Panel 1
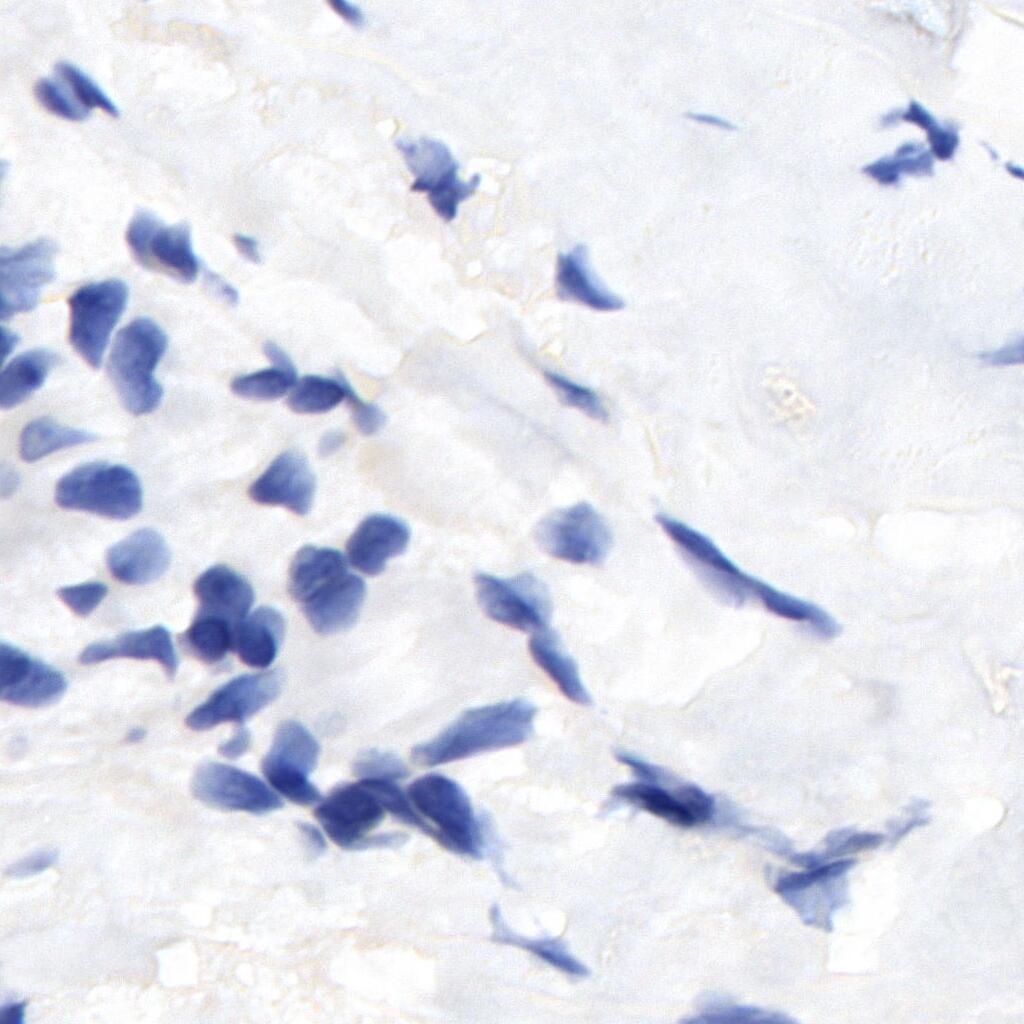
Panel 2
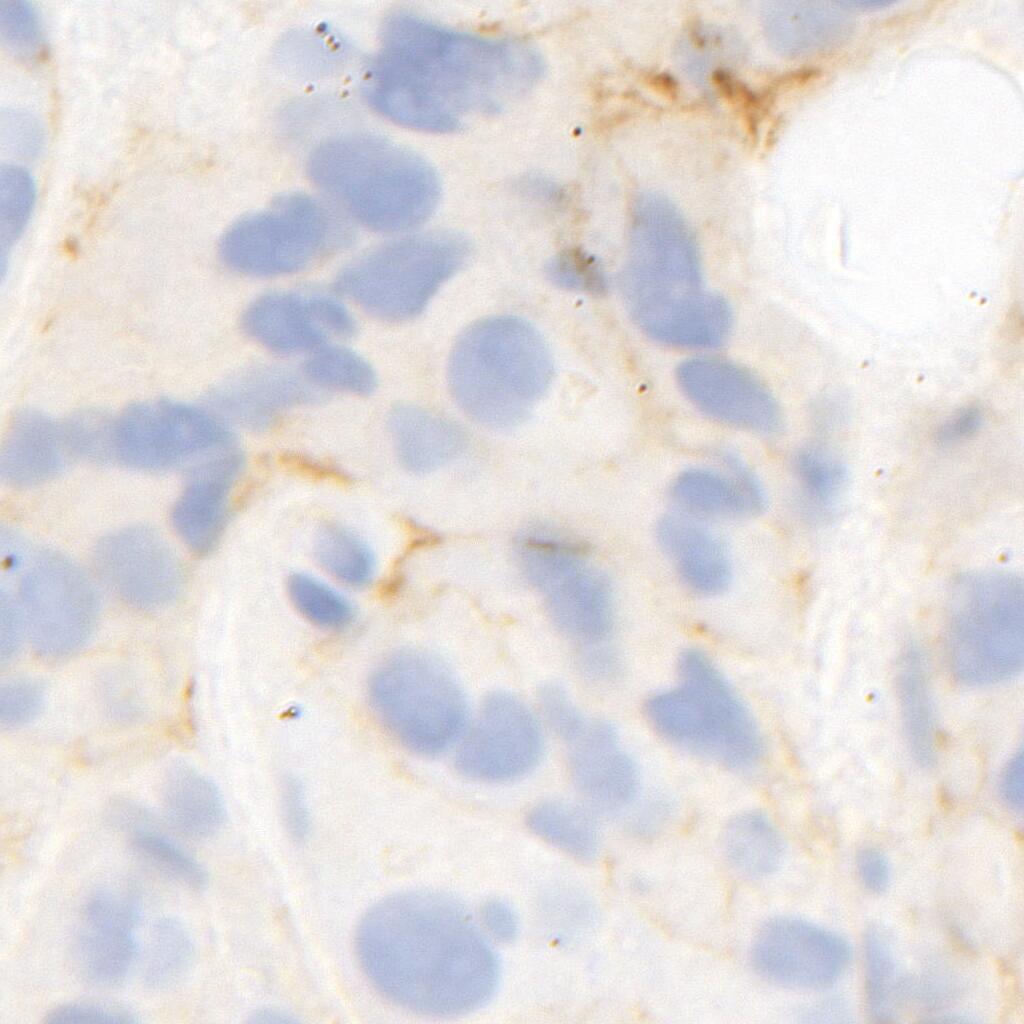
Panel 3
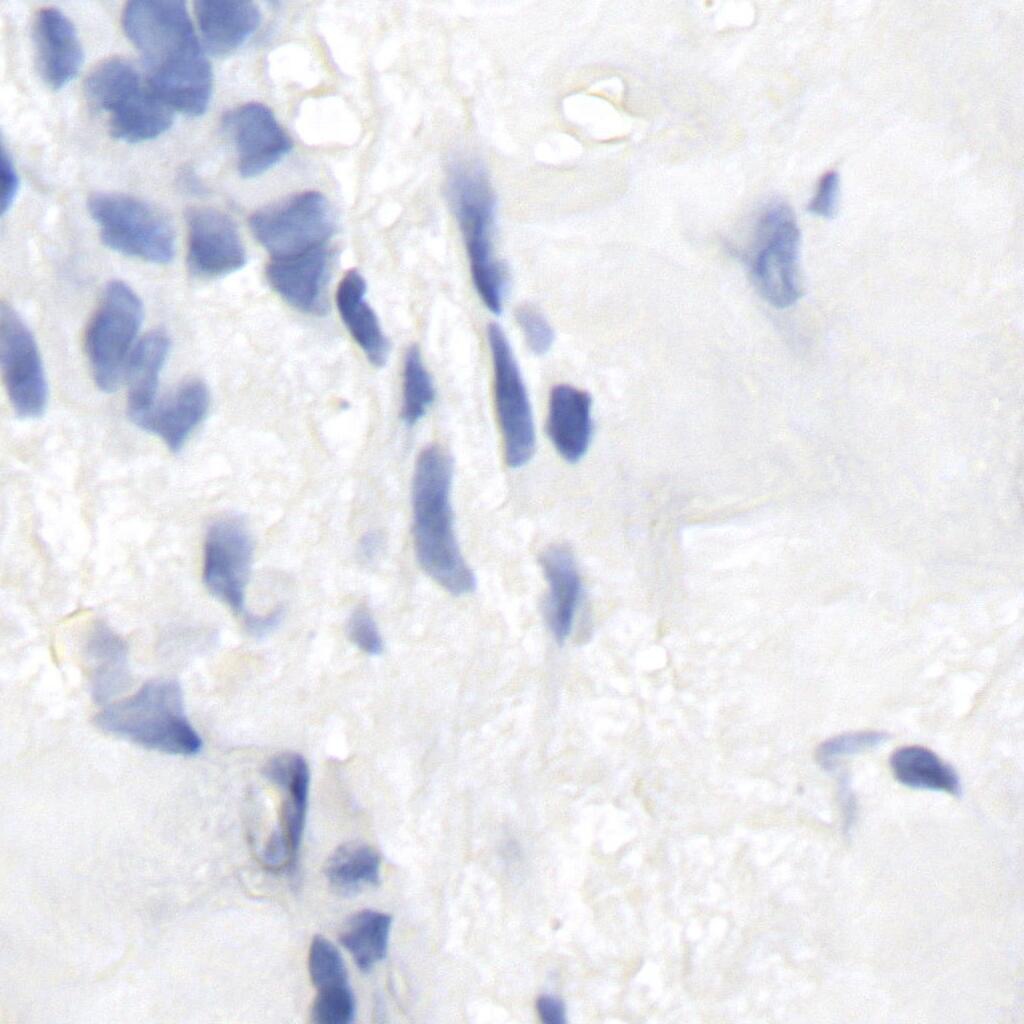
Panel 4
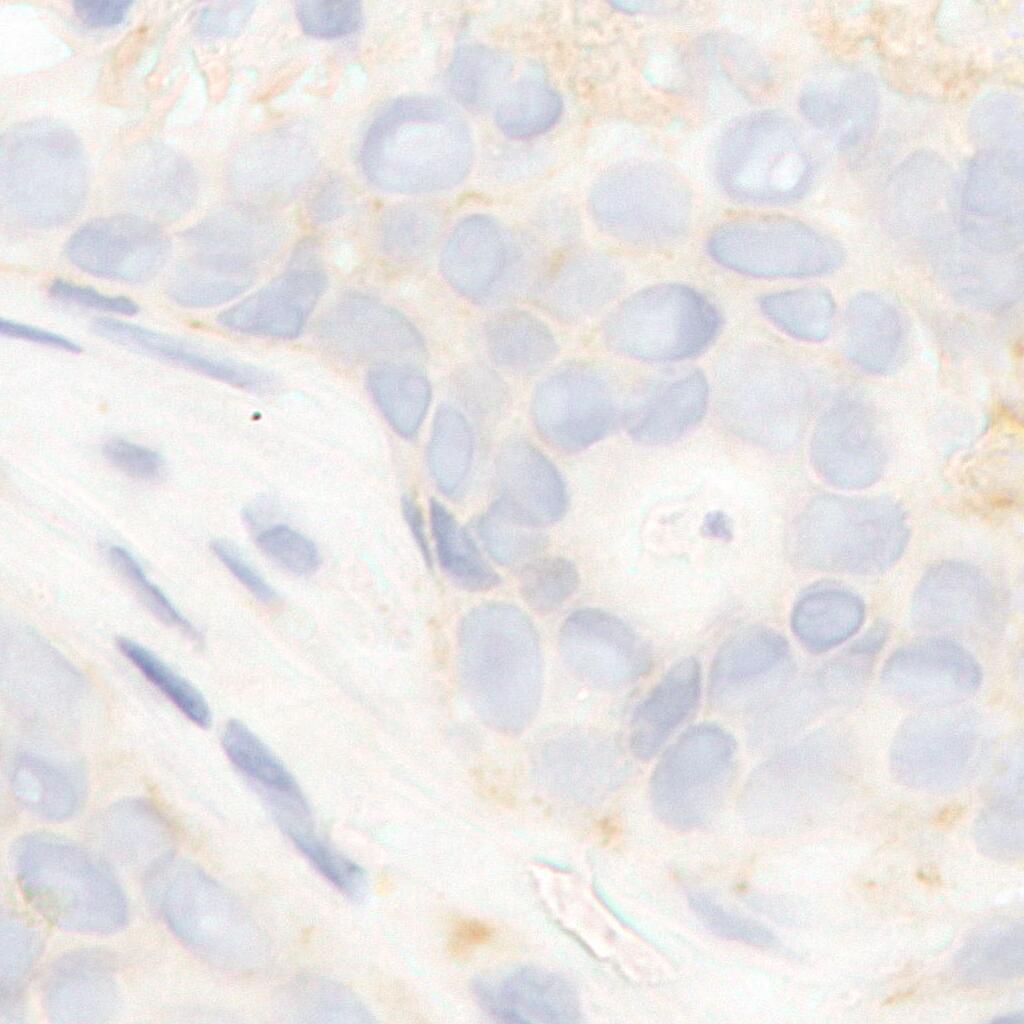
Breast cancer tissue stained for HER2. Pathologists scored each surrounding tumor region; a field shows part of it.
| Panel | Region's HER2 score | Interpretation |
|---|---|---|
| 1 | 0 | negative |
| 2 | 1+ | negative |
| 3 | 0 | negative |
| 4 | 0 | negative |